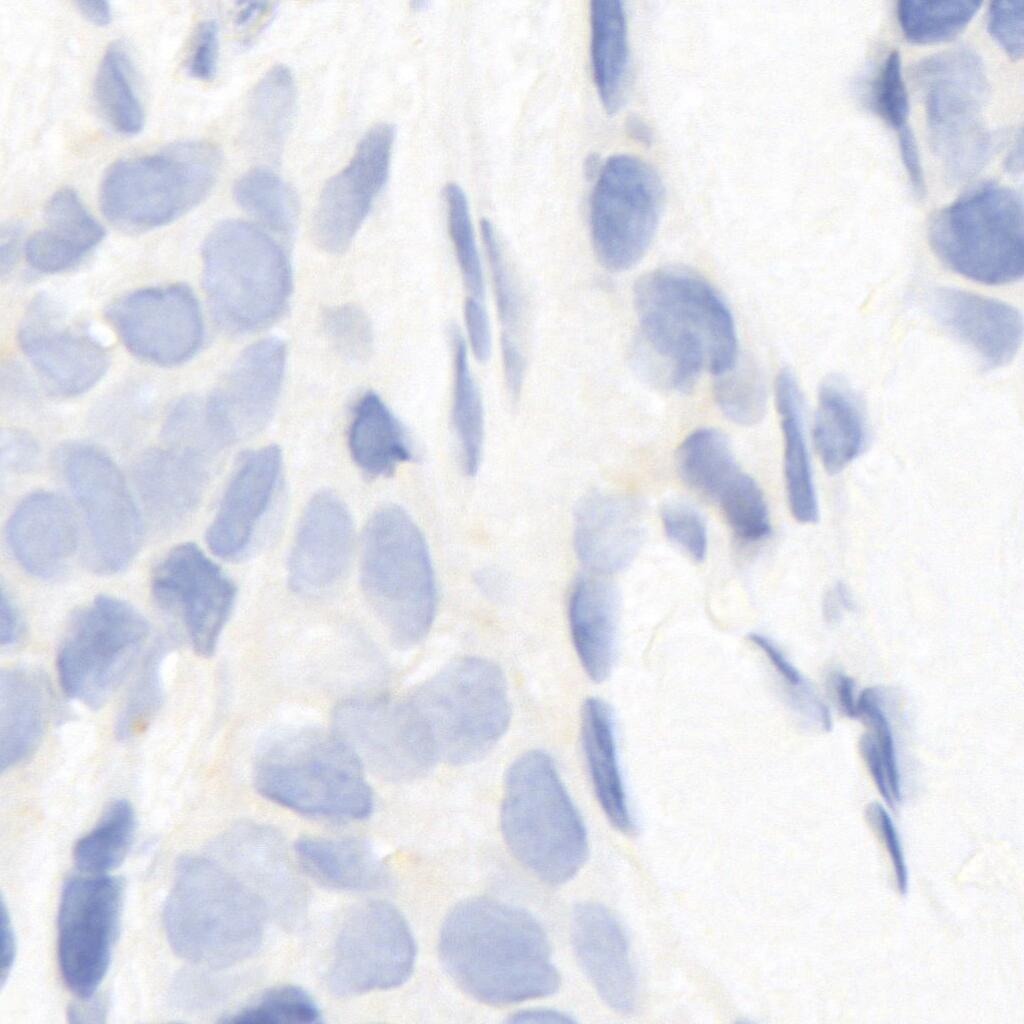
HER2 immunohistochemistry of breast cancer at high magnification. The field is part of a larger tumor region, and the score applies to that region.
{"region_her2_ihc_score": "0", "interpretation": "negative"}